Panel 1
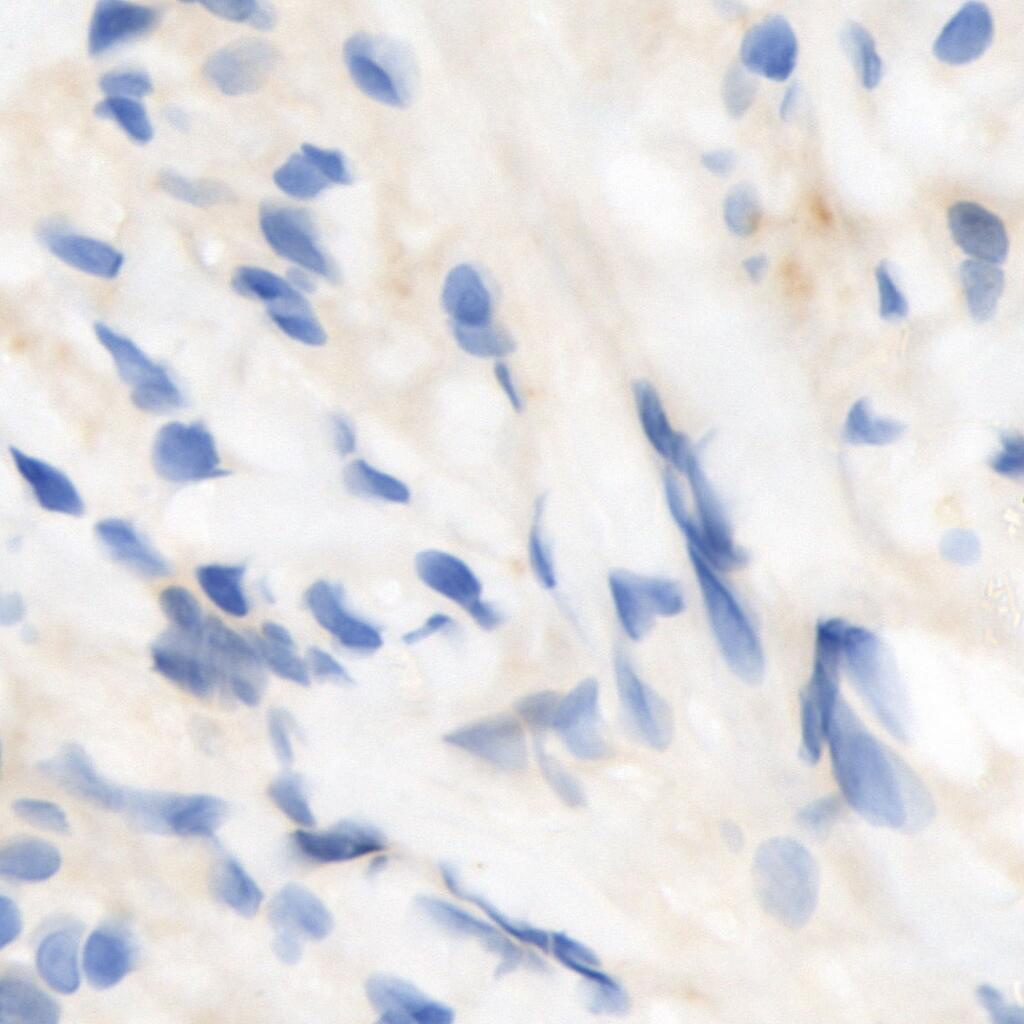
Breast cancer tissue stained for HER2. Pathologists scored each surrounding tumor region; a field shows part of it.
{"region_her2_ihc_score": "0", "interpretation": "negative"}
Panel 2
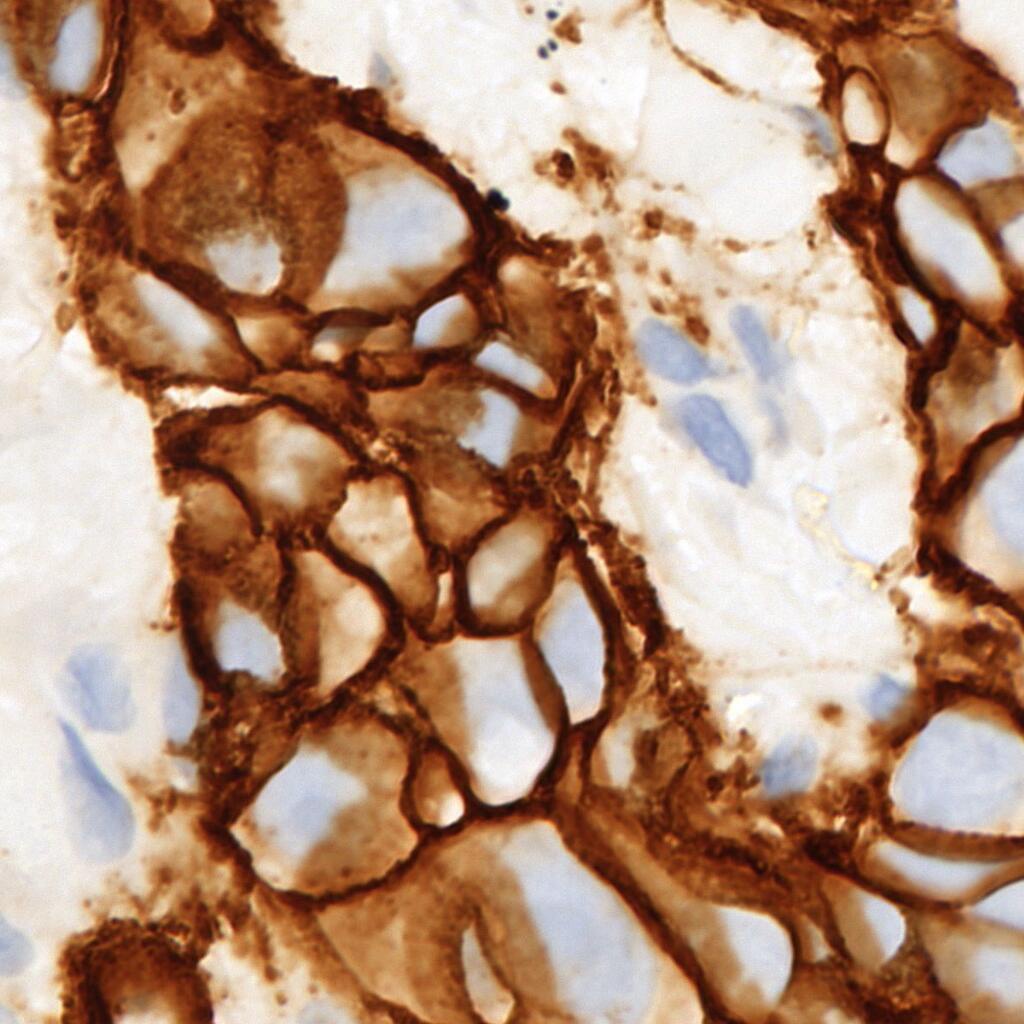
{"region_her2_ihc_score": "3+", "interpretation": "positive"}